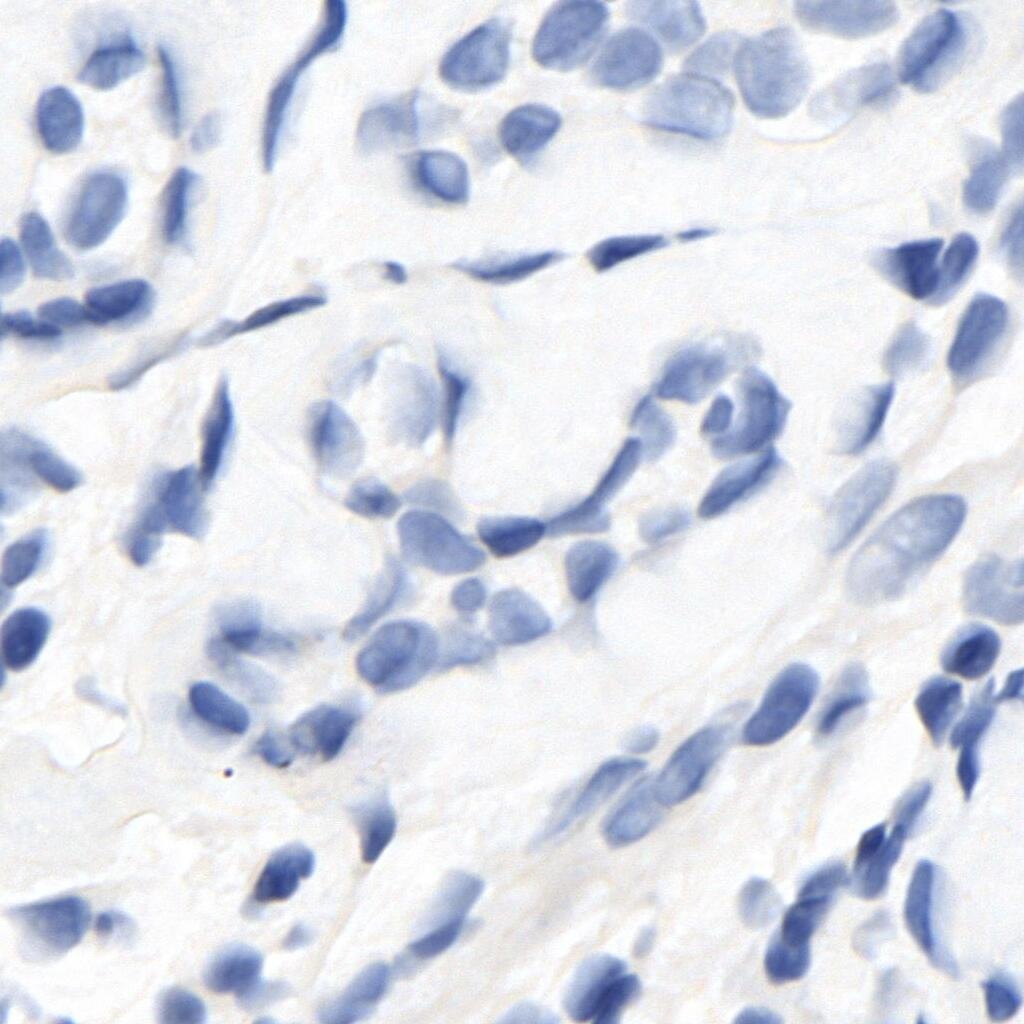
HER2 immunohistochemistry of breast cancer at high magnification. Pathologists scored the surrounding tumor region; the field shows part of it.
{"region_her2_score": "0", "interpretation": "negative"}